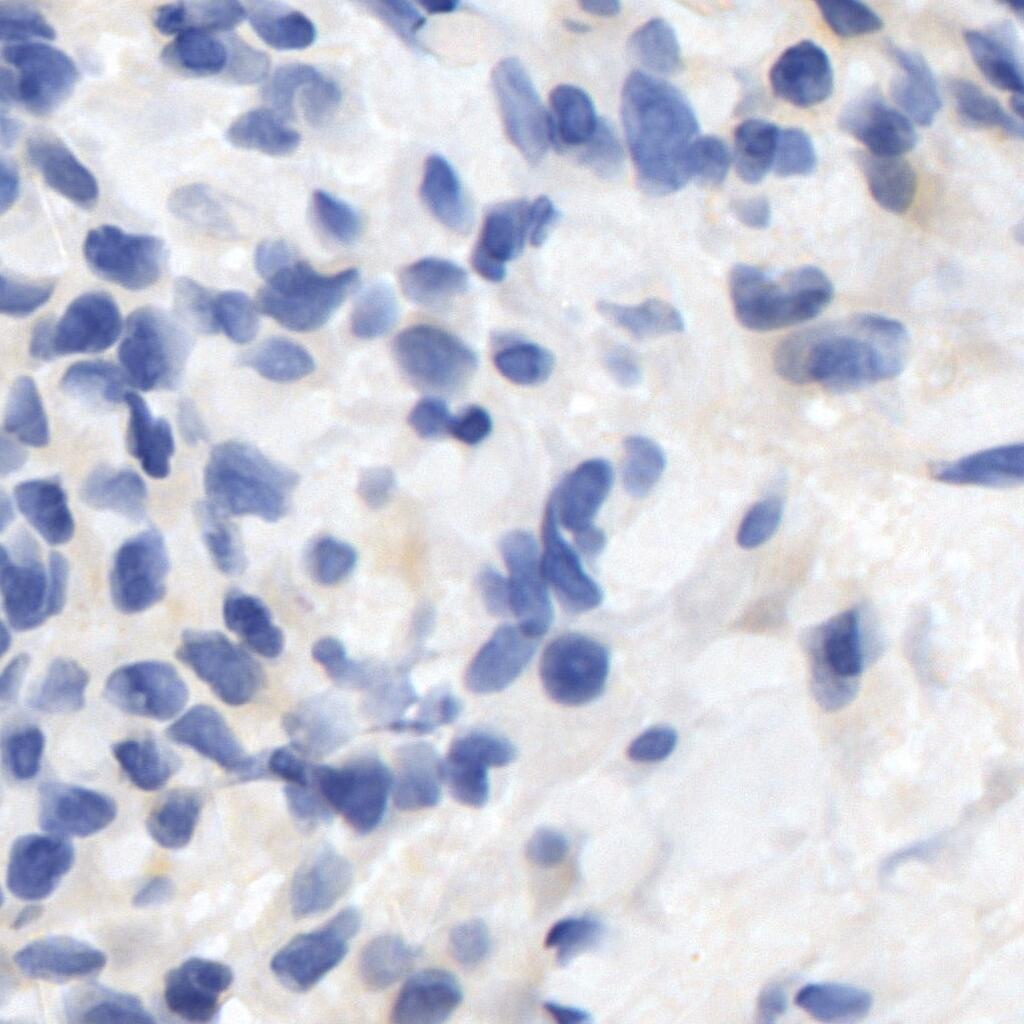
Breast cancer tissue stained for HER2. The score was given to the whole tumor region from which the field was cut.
The region scores 0, which is negative.